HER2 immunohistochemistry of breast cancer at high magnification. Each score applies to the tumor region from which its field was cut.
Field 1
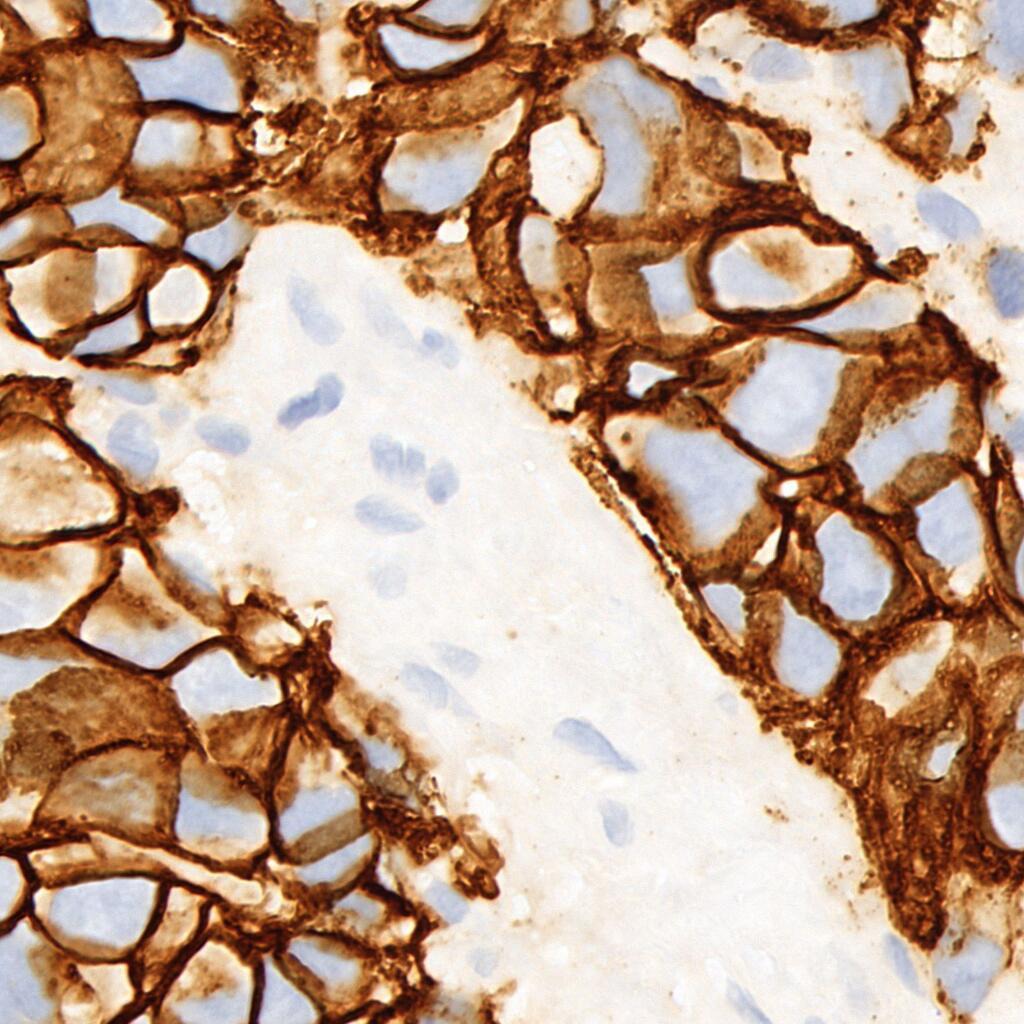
The region is positive for HER2 by immunohistochemistry (score 3+). One field does not decide a patient's score, which is read over all tumor cells in the specimen.
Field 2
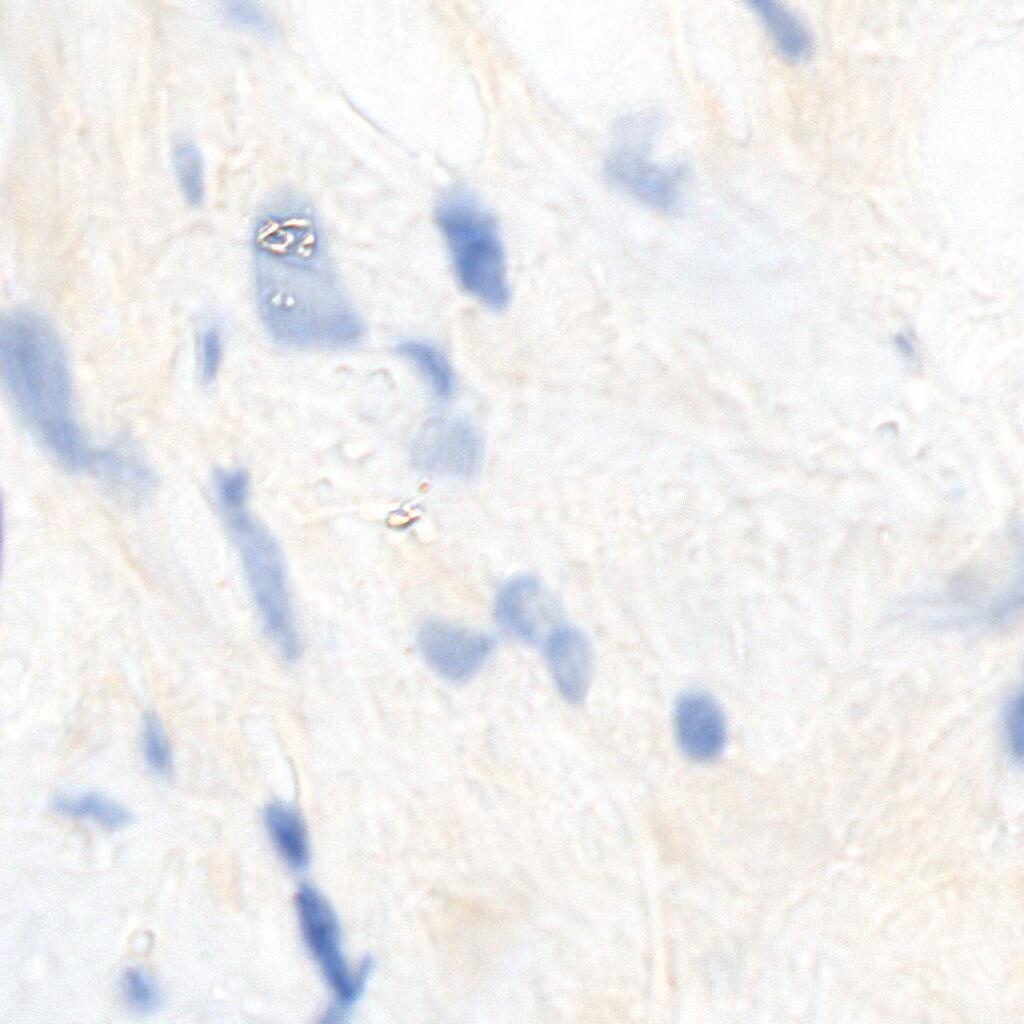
The region scores 0, which is negative.
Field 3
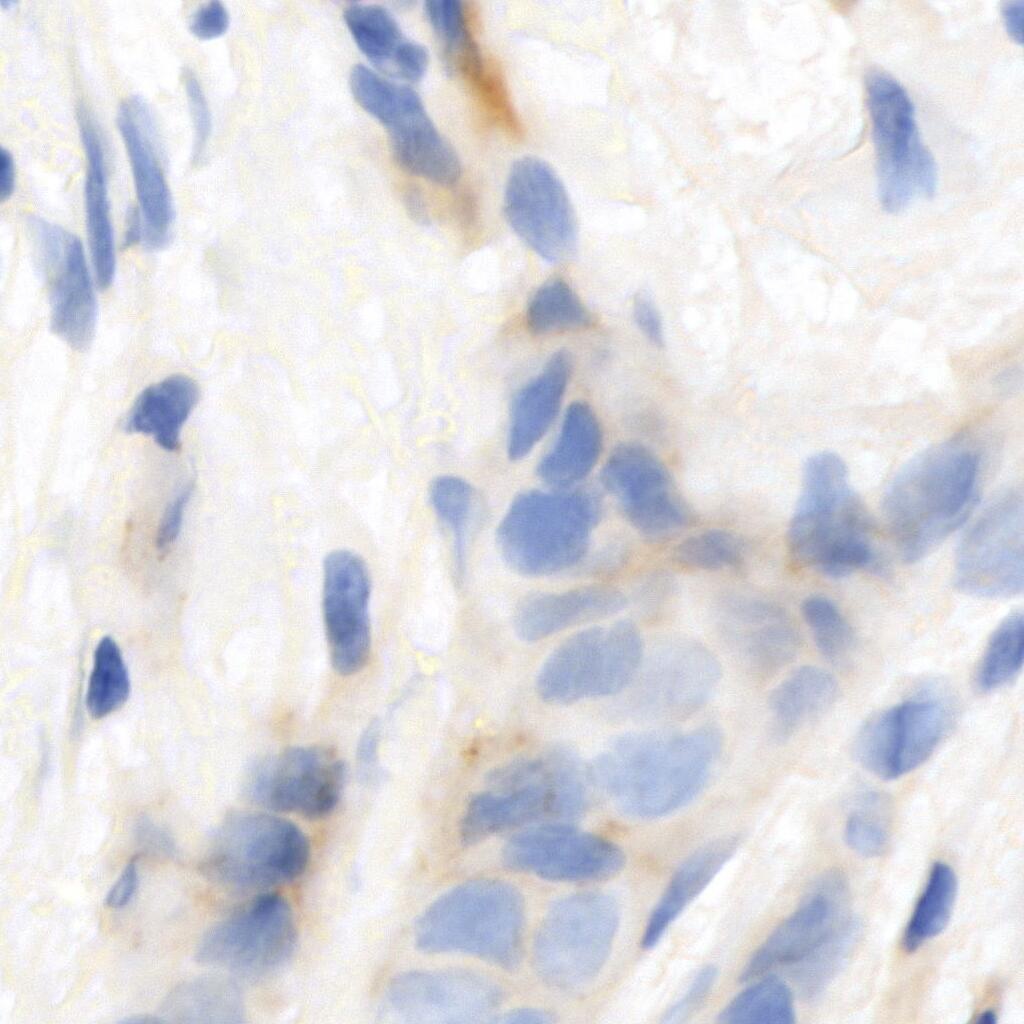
The region is negative for HER2 by immunohistochemistry (score 1+).